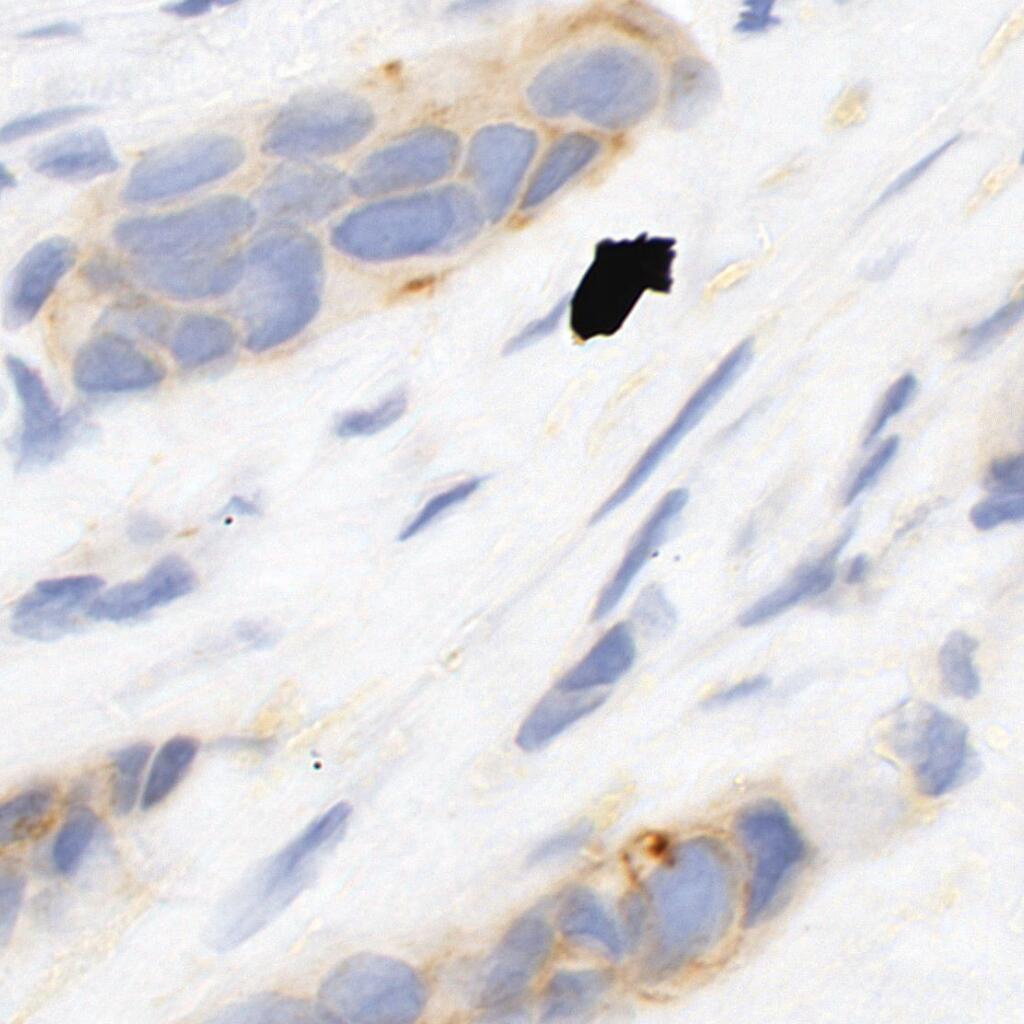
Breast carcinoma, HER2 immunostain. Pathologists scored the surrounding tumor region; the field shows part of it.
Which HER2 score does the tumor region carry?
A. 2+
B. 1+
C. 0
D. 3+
B. 1+